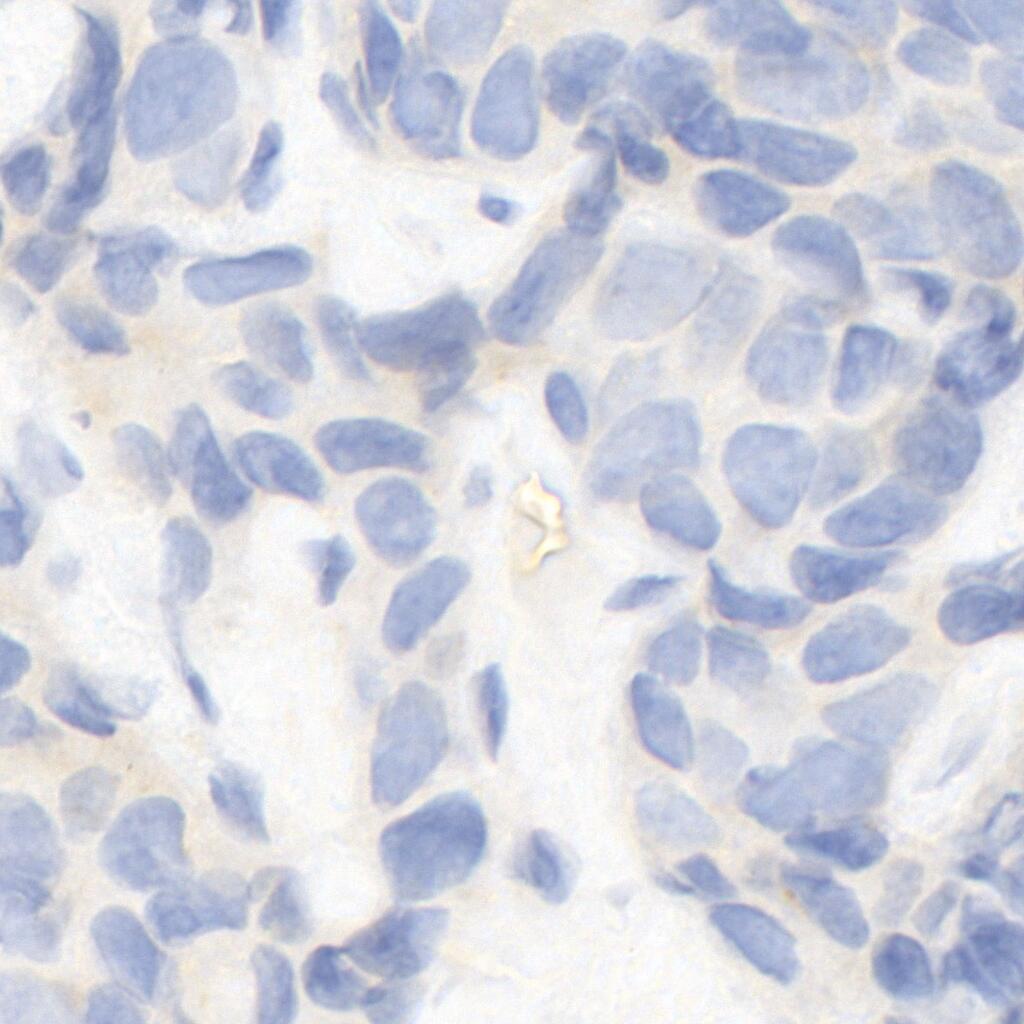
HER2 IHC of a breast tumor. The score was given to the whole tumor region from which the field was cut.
{"region_her2_score": "0", "interpretation": "negative"}